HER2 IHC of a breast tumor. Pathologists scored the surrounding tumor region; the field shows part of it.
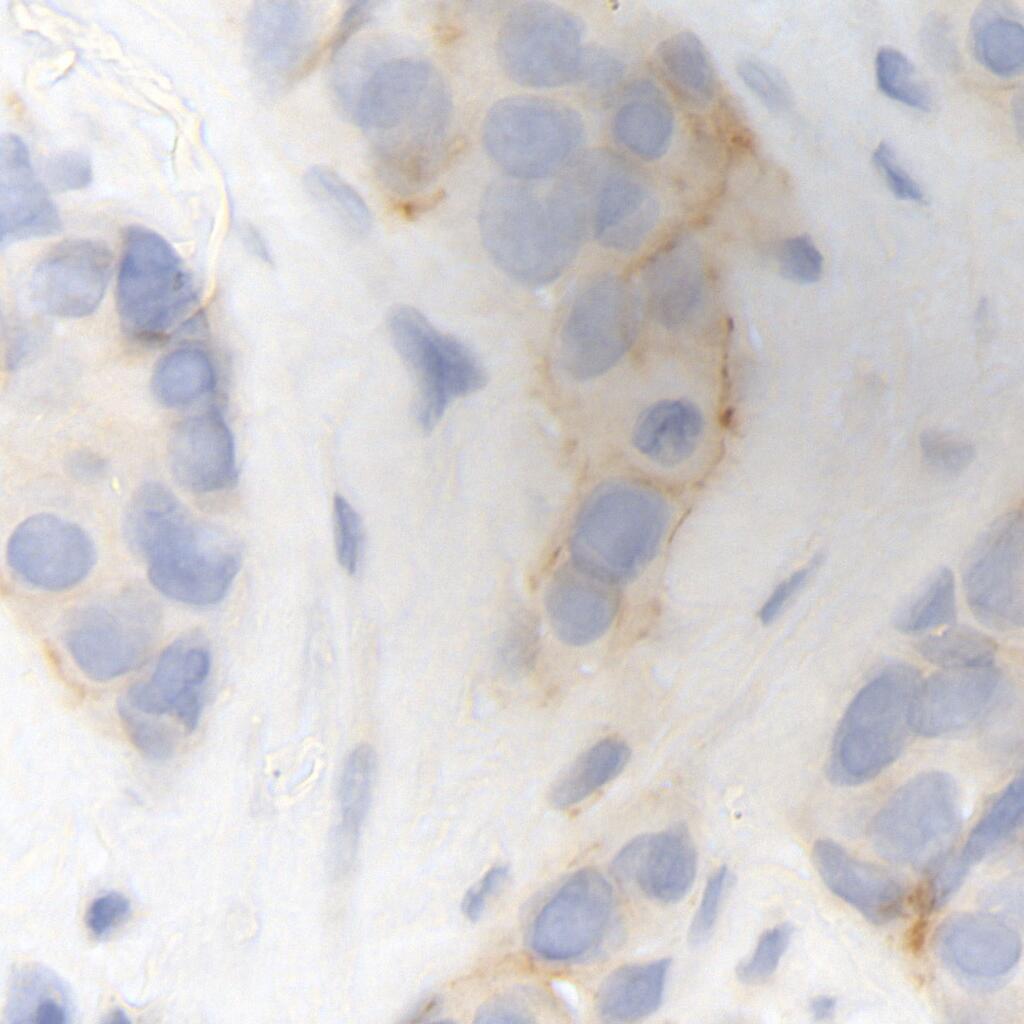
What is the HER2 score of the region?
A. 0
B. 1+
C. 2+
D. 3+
B. 1+